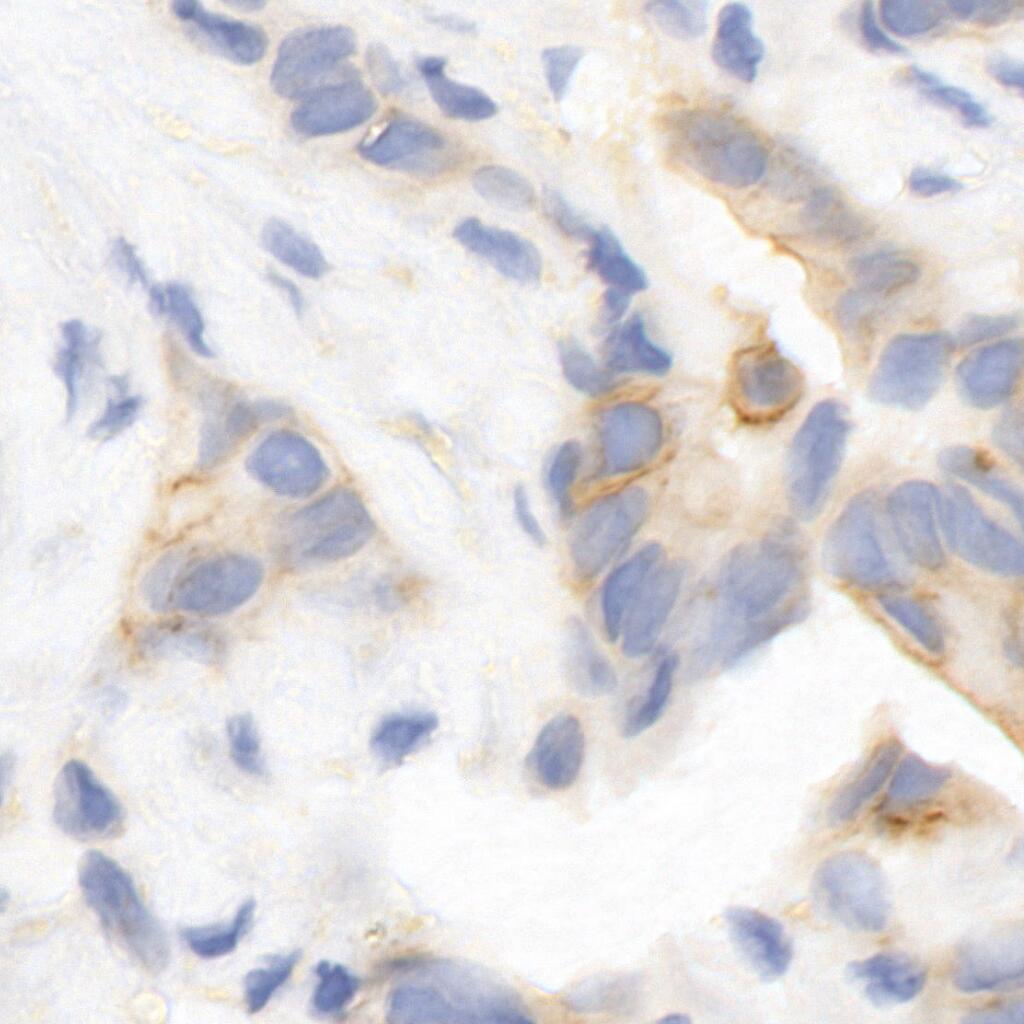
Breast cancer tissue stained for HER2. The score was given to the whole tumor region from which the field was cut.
The region scores 1+, a score defined as faint or weak, incomplete membrane staining. The result is negative.